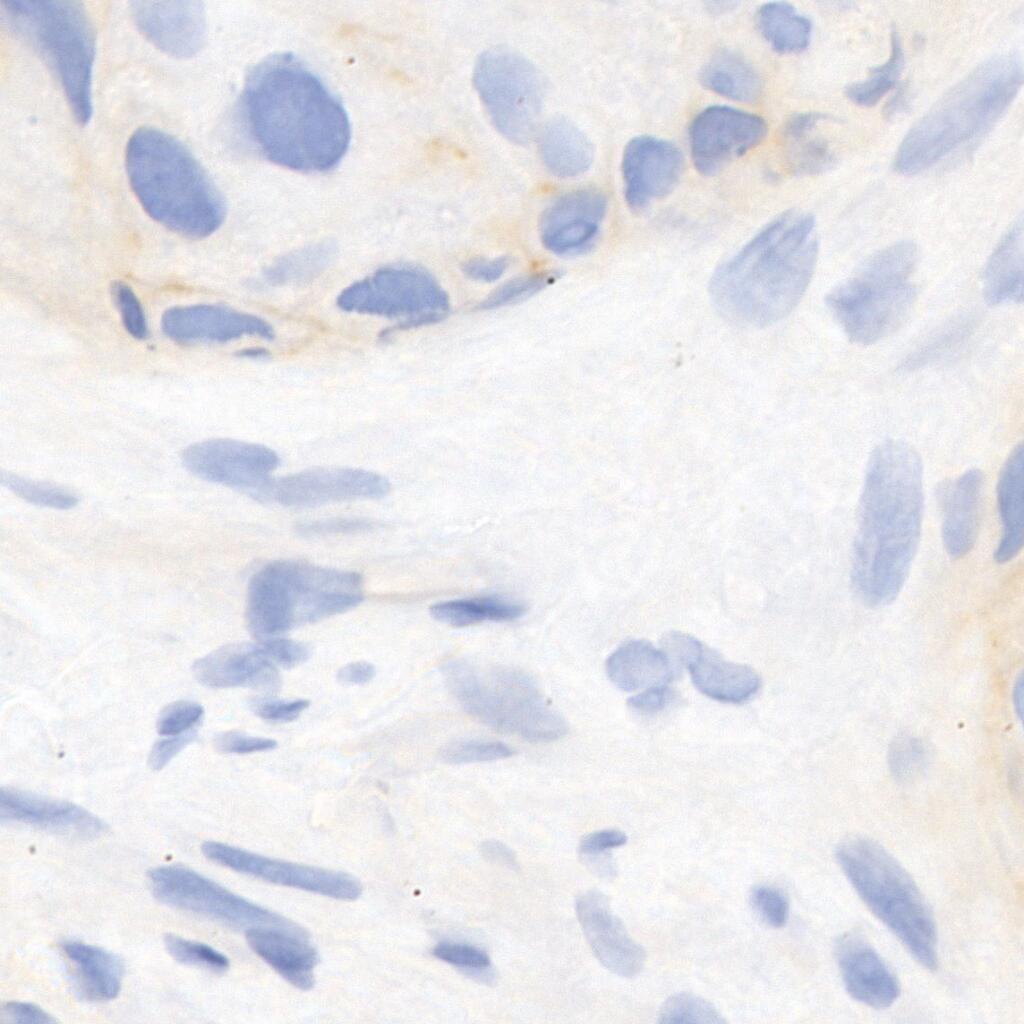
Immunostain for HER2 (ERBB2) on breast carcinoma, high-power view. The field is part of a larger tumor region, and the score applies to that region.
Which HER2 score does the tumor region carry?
The region is negative for HER2 by immunohistochemistry (score 0).